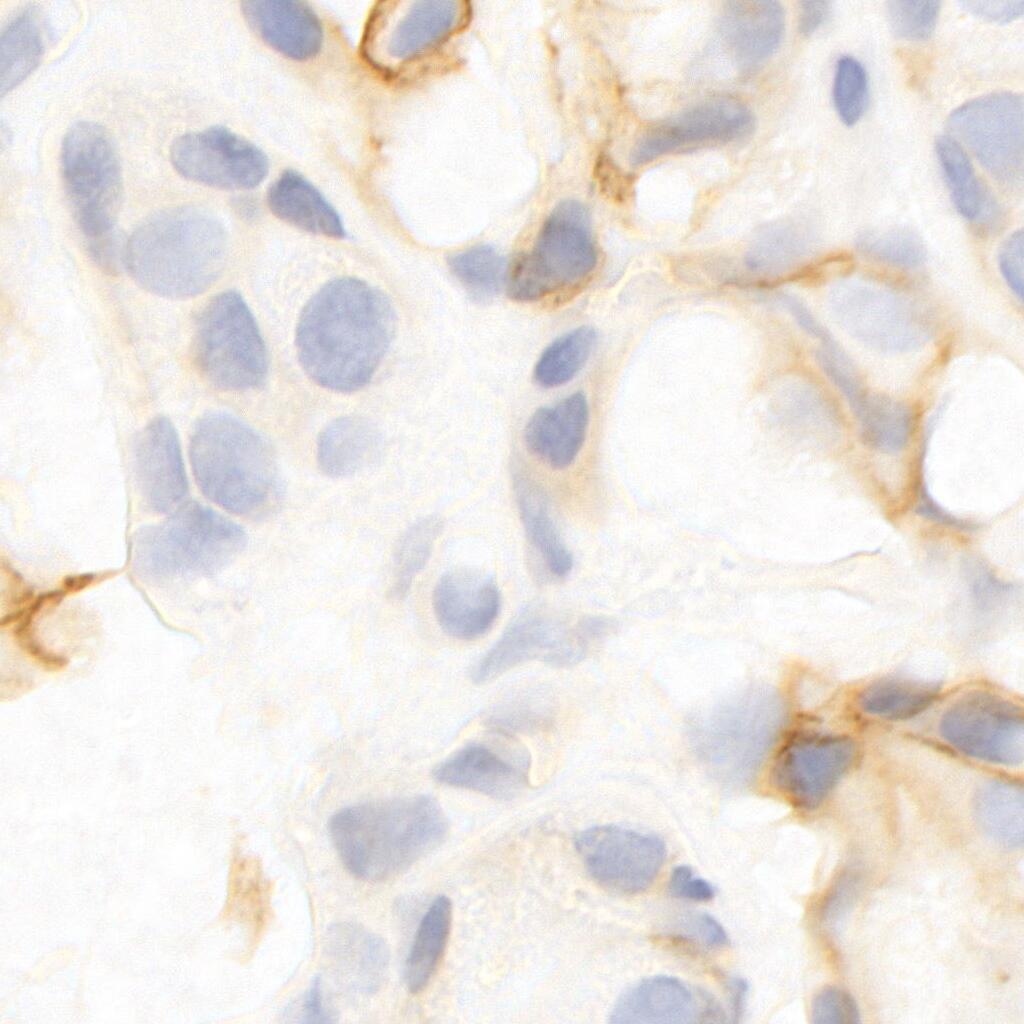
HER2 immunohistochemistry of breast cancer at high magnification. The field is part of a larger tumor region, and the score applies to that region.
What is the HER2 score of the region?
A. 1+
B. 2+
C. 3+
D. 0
A. 1+